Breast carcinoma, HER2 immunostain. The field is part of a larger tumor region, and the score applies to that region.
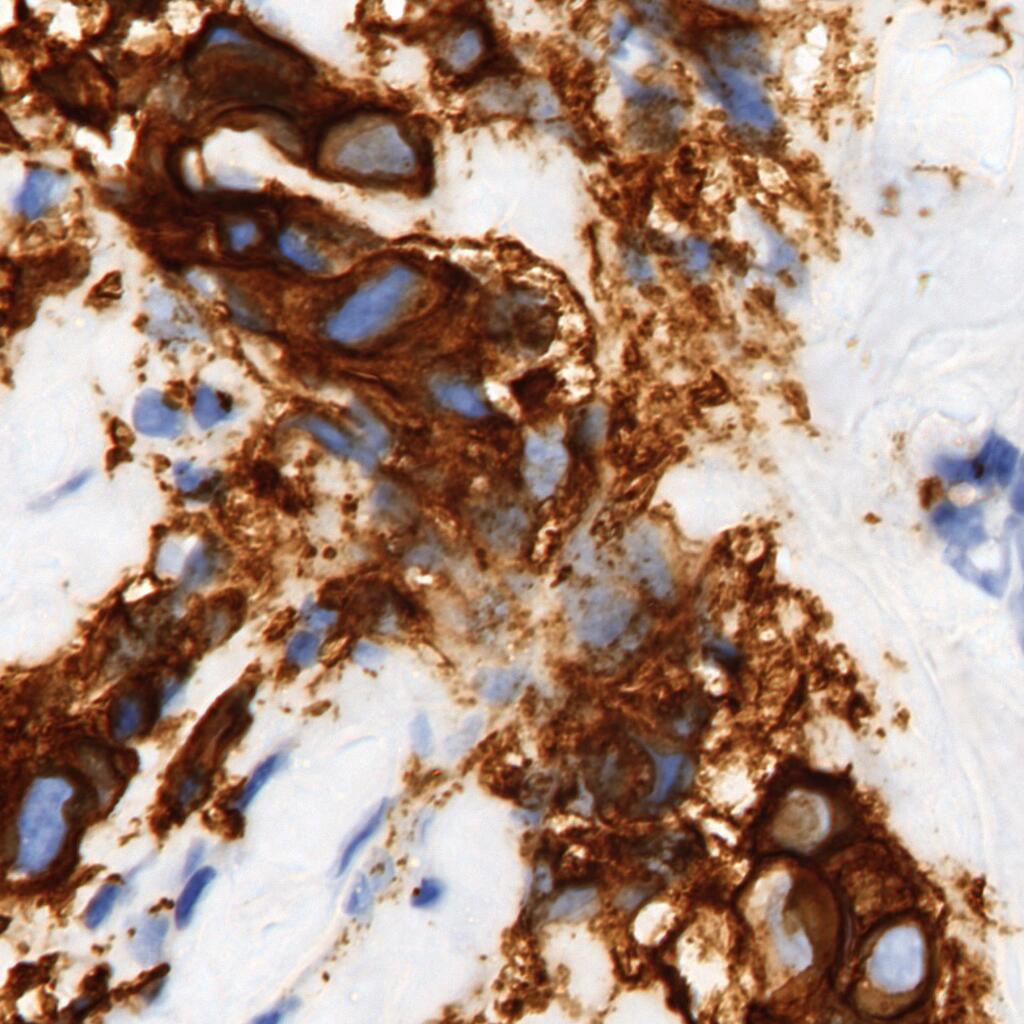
The region scores 3+, a score defined as strong, complete circumferential membrane staining in more than 10% of tumor cells. The result is positive.